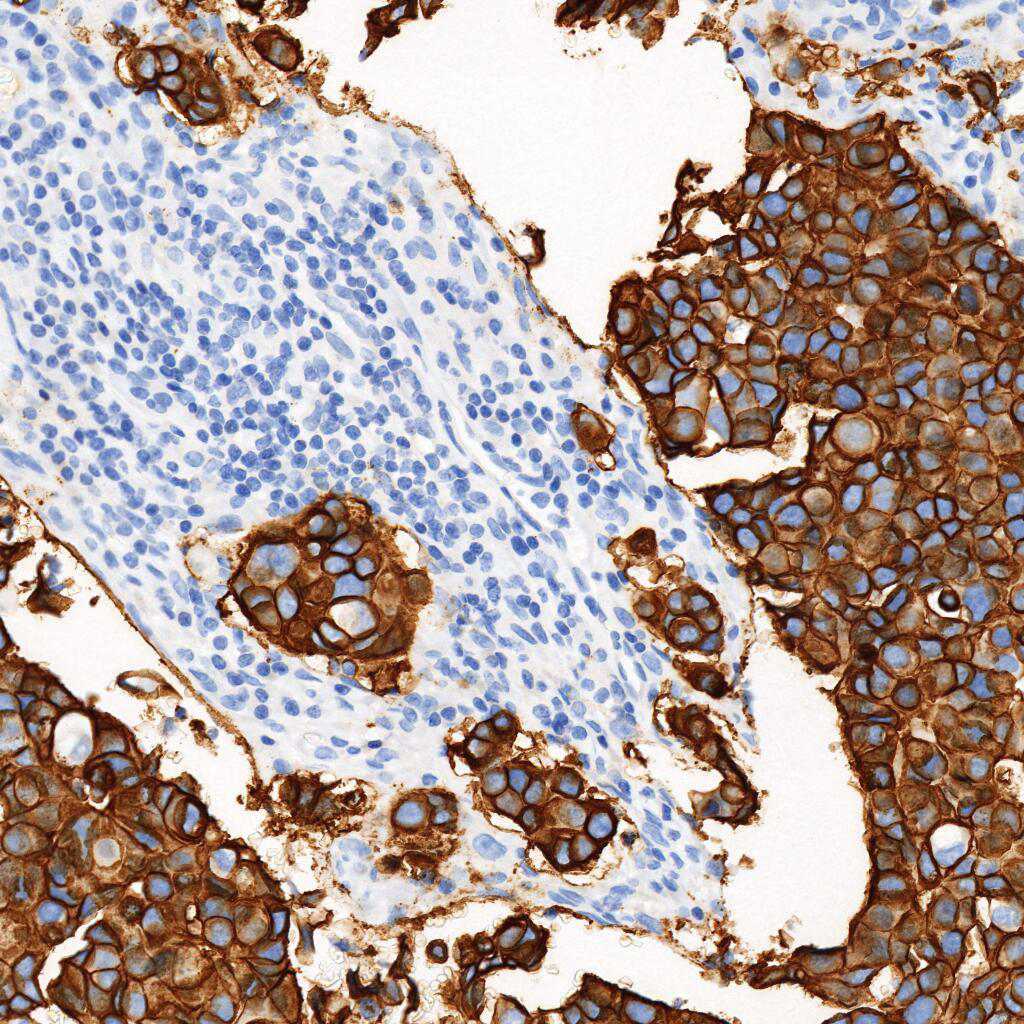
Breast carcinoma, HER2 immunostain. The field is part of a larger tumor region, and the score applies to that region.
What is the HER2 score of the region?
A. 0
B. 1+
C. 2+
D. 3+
D. 3+